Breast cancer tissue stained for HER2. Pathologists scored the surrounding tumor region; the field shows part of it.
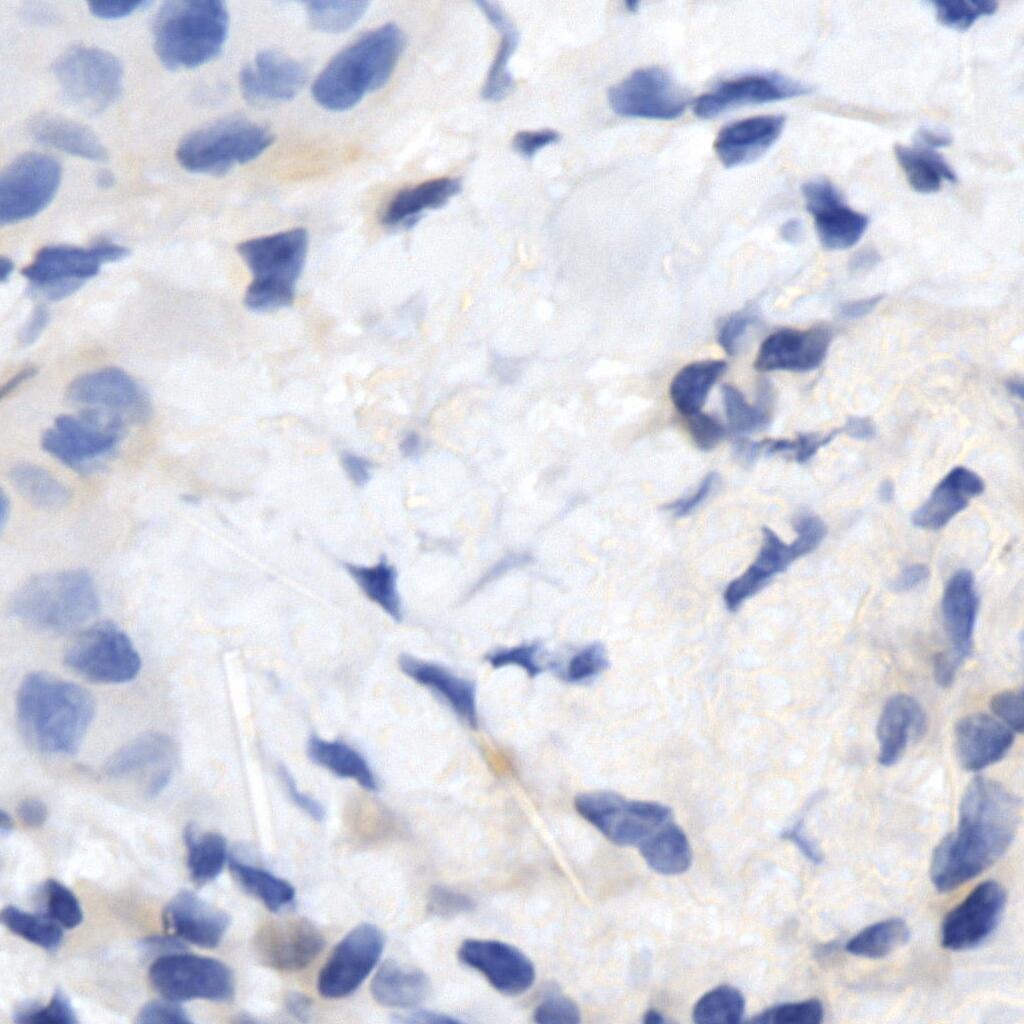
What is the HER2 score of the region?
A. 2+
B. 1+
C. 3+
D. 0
D. 0